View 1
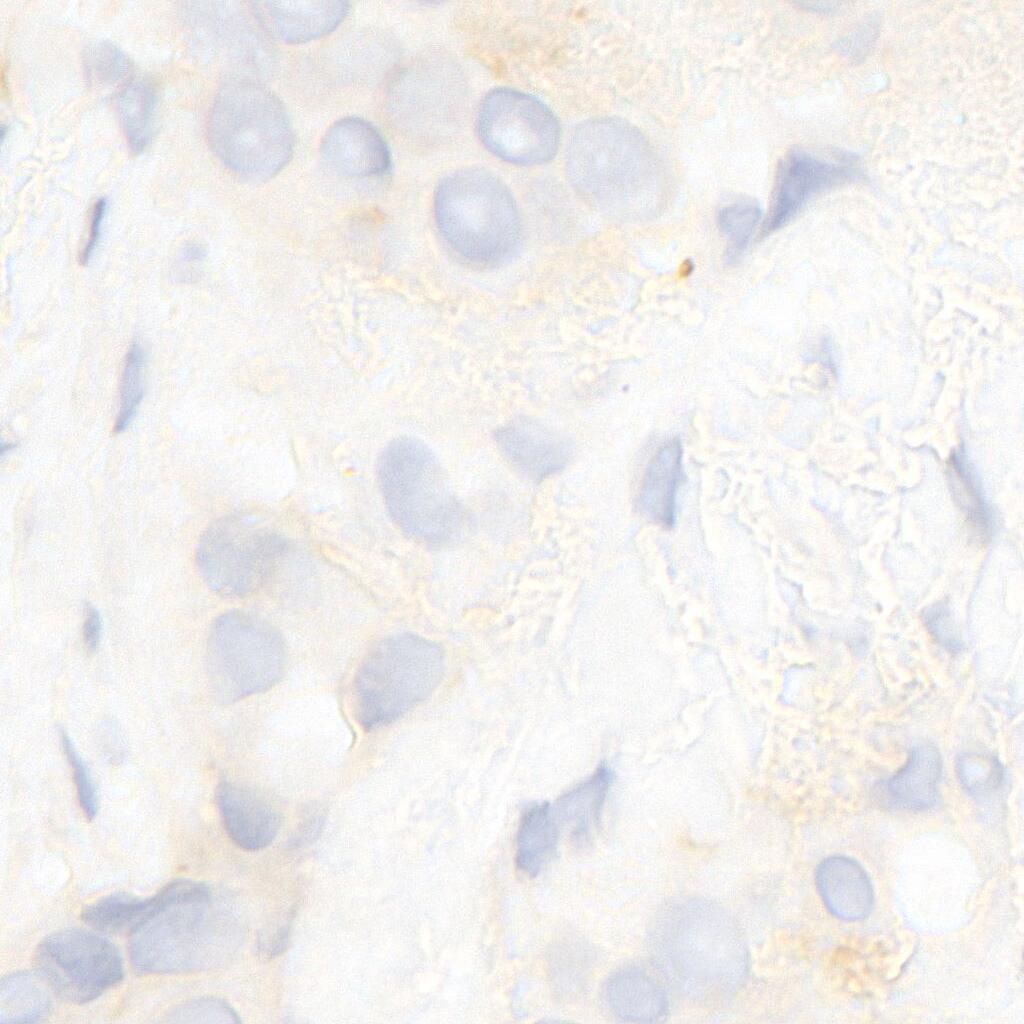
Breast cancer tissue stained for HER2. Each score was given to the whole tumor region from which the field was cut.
{"region_her2_ihc_score": "0", "interpretation": "negative"}
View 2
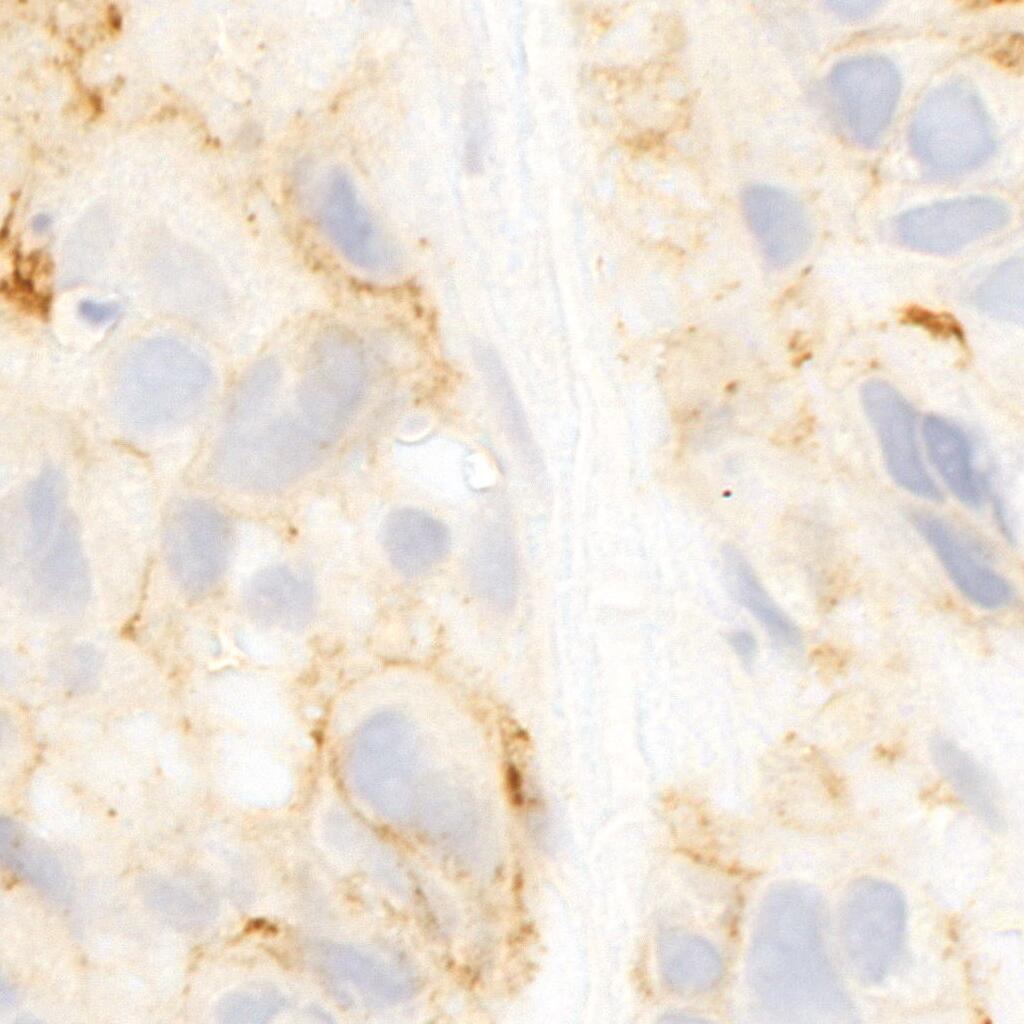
{"region_her2_score": "1+", "interpretation": "negative"}
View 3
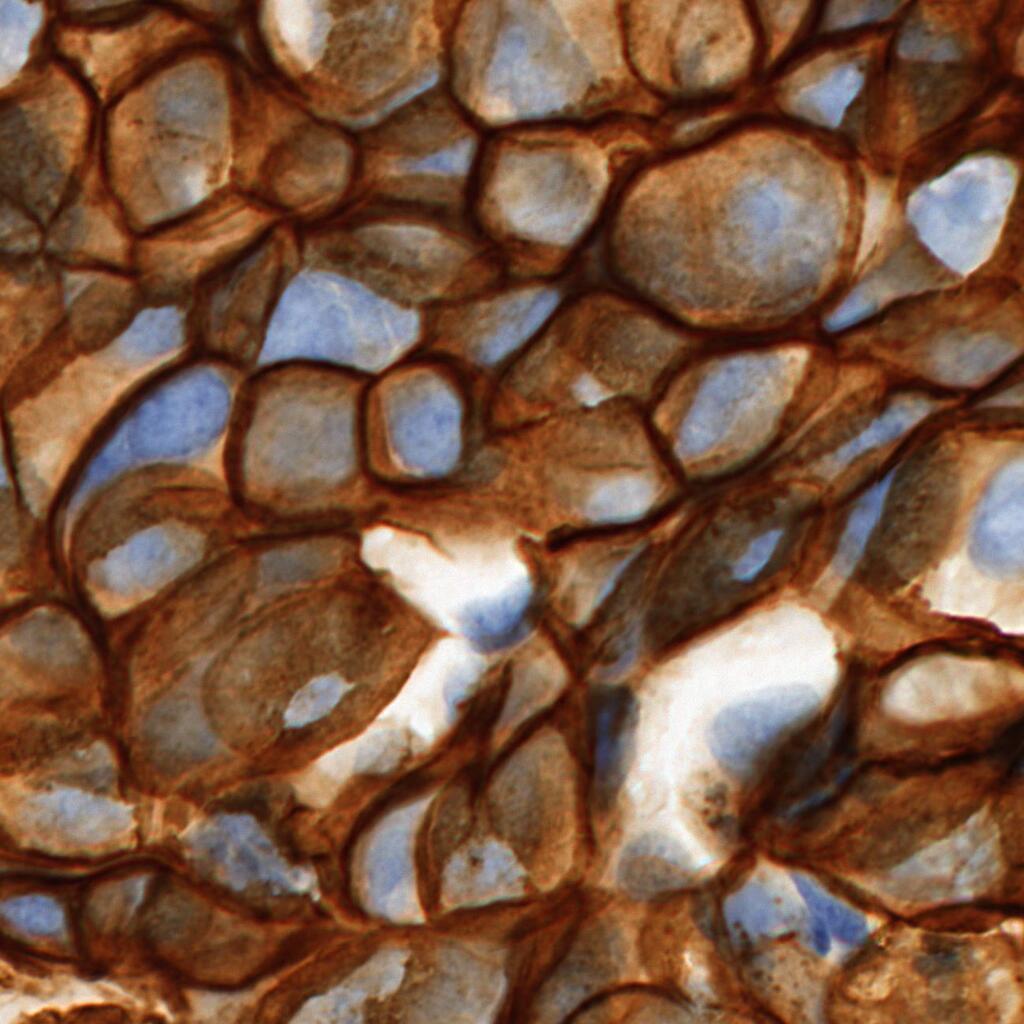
{"region_her2_score": "3+", "interpretation": "positive"}